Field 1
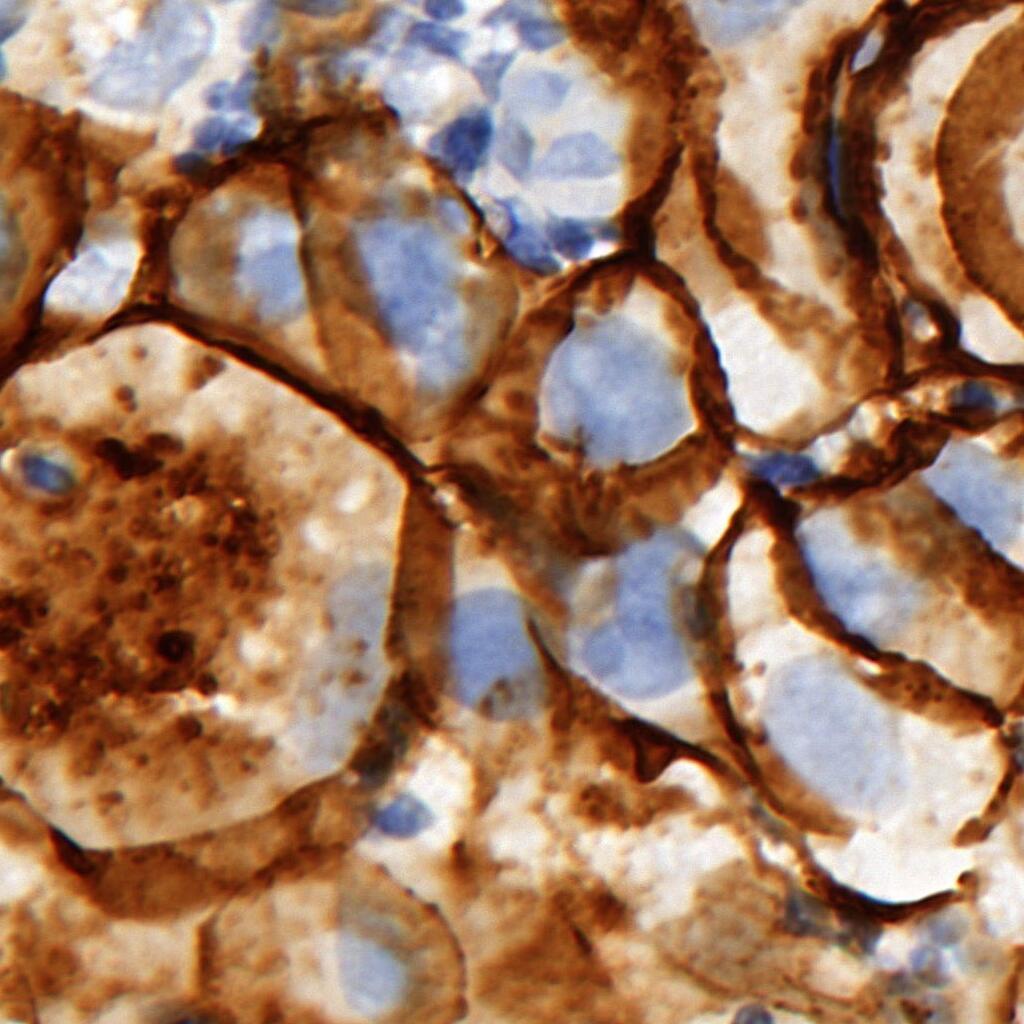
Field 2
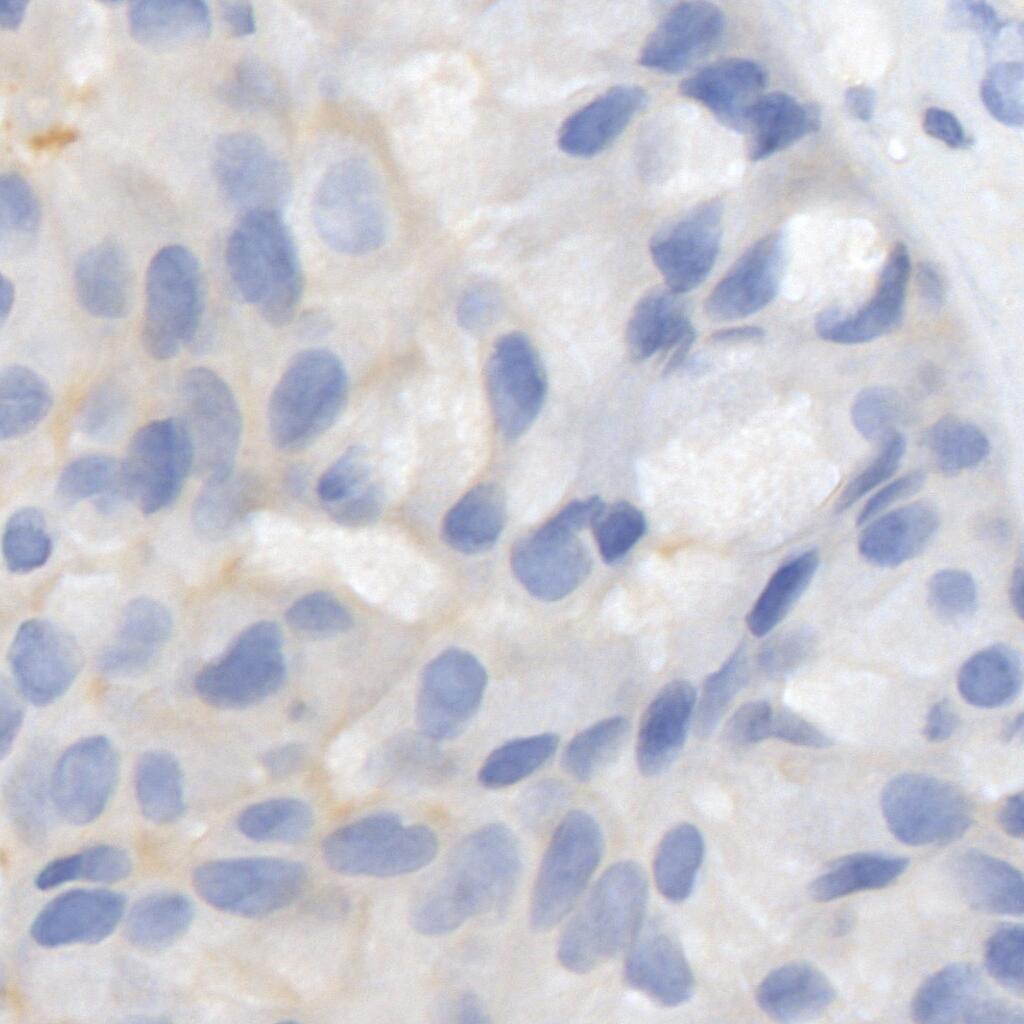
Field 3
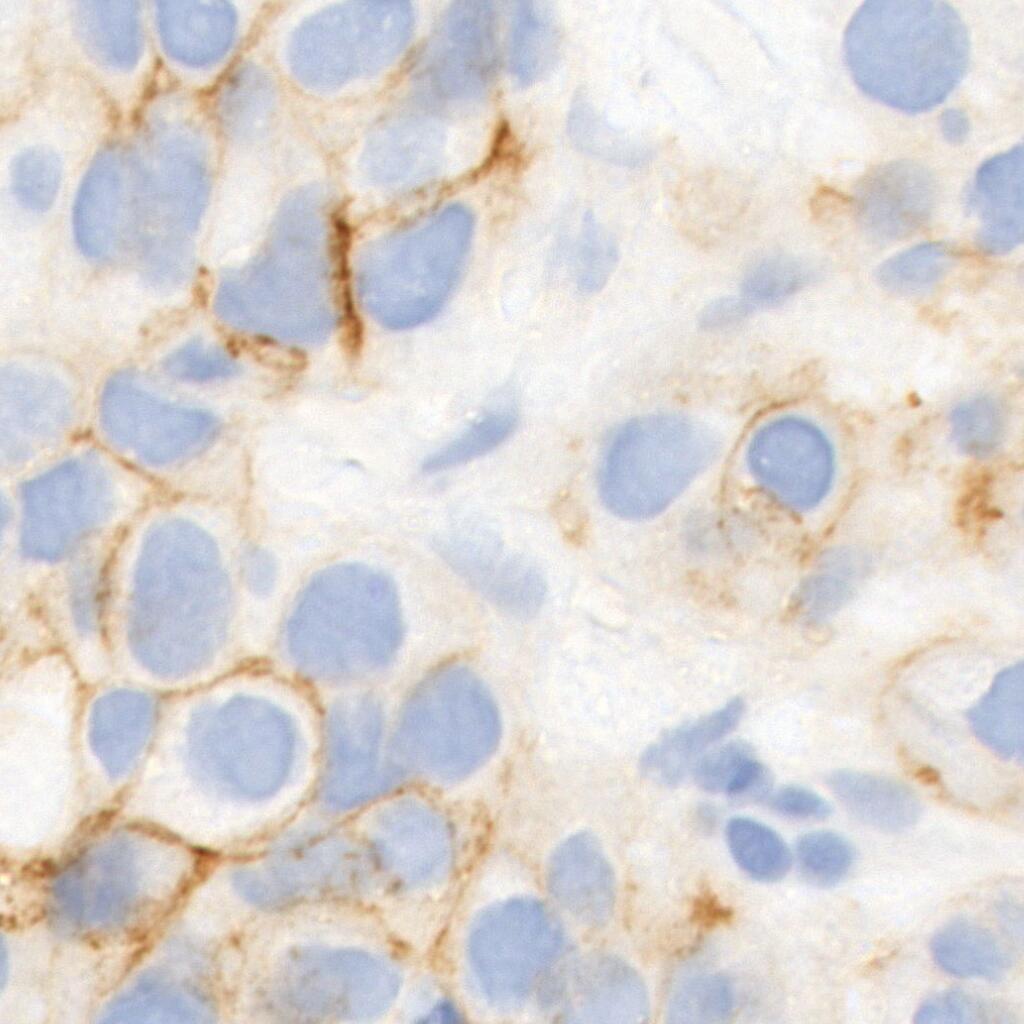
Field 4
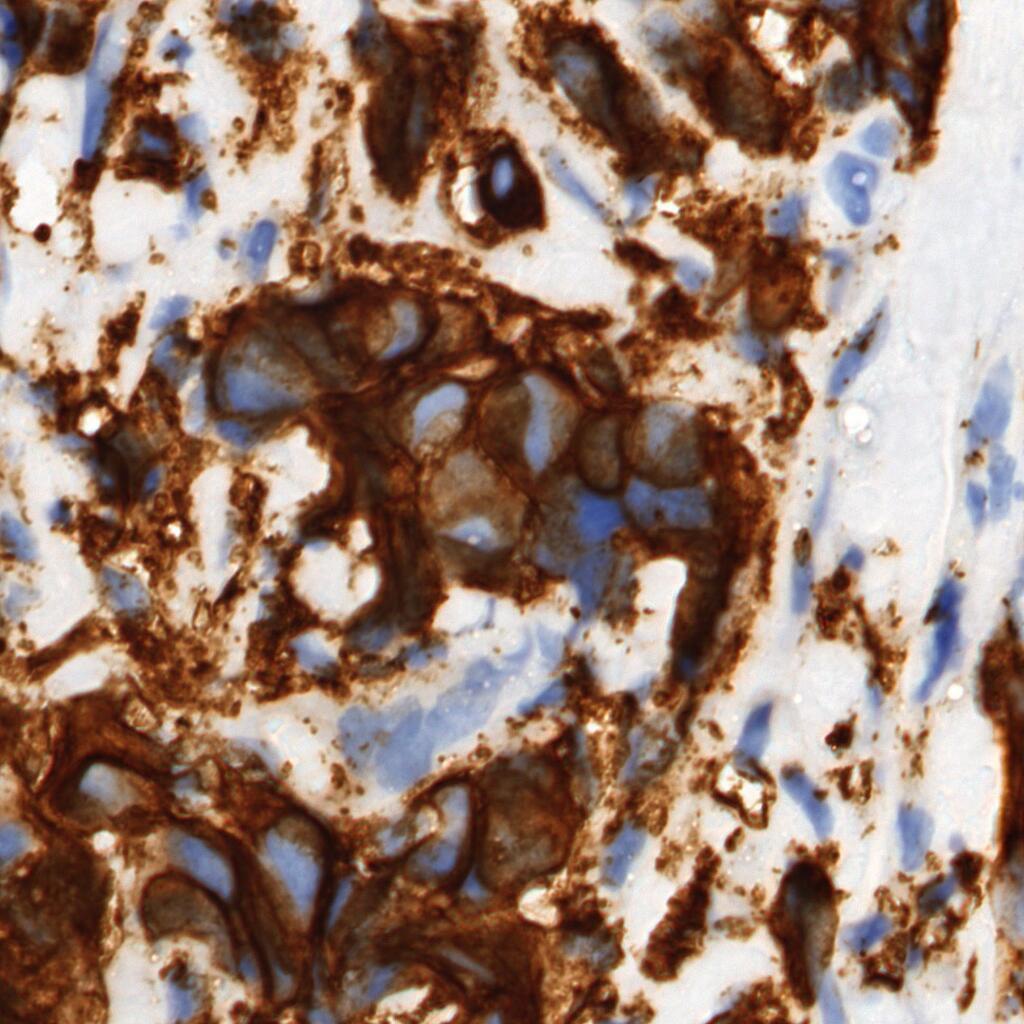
HER2 immunohistochemistry of breast cancer at high magnification.
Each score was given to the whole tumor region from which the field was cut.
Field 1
Region's HER2 IHC score: 3+, positive.
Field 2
HER2 score of the region: 0, negative.
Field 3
Region's HER2 IHC score: 1+, negative.
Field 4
The region is positive for HER2 by immunohistochemistry (score 3+).